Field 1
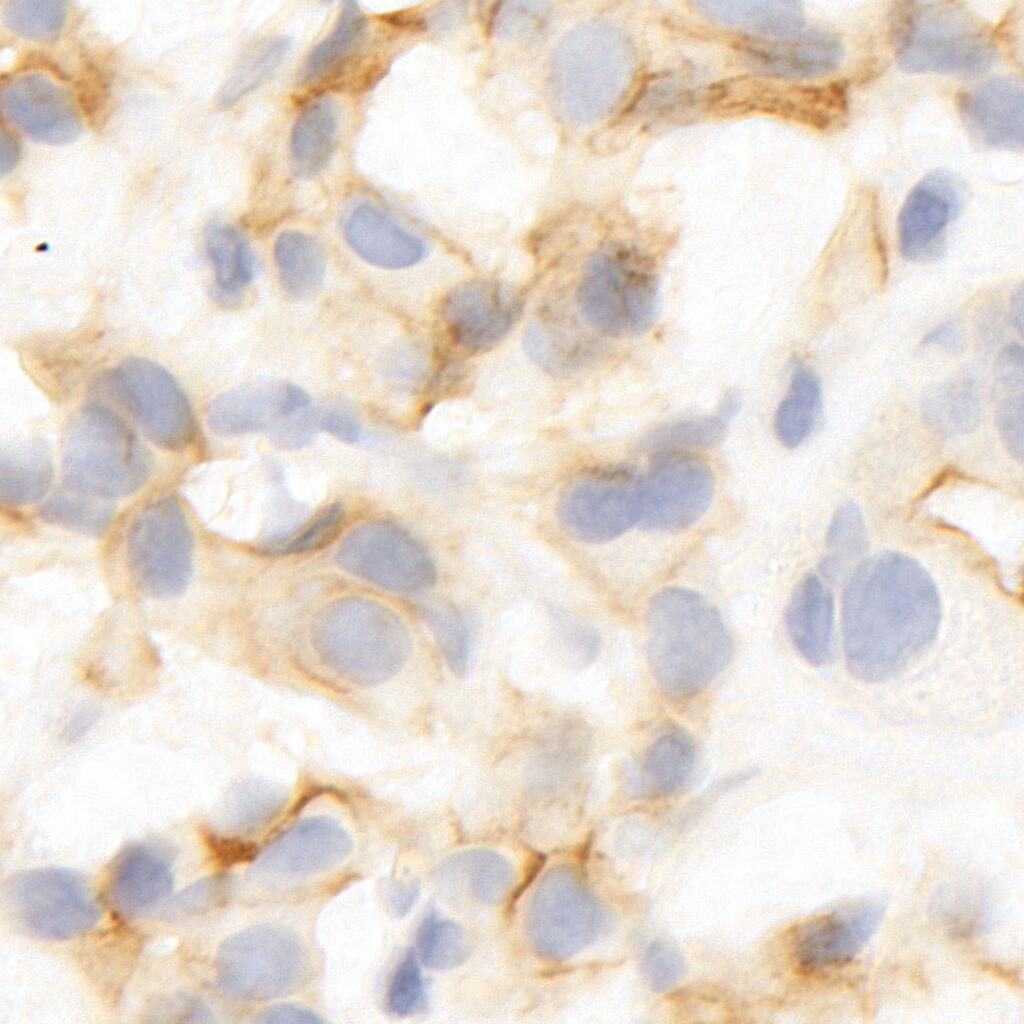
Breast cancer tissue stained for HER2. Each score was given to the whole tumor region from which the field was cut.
Region's HER2 IHC score: 1+, negative.
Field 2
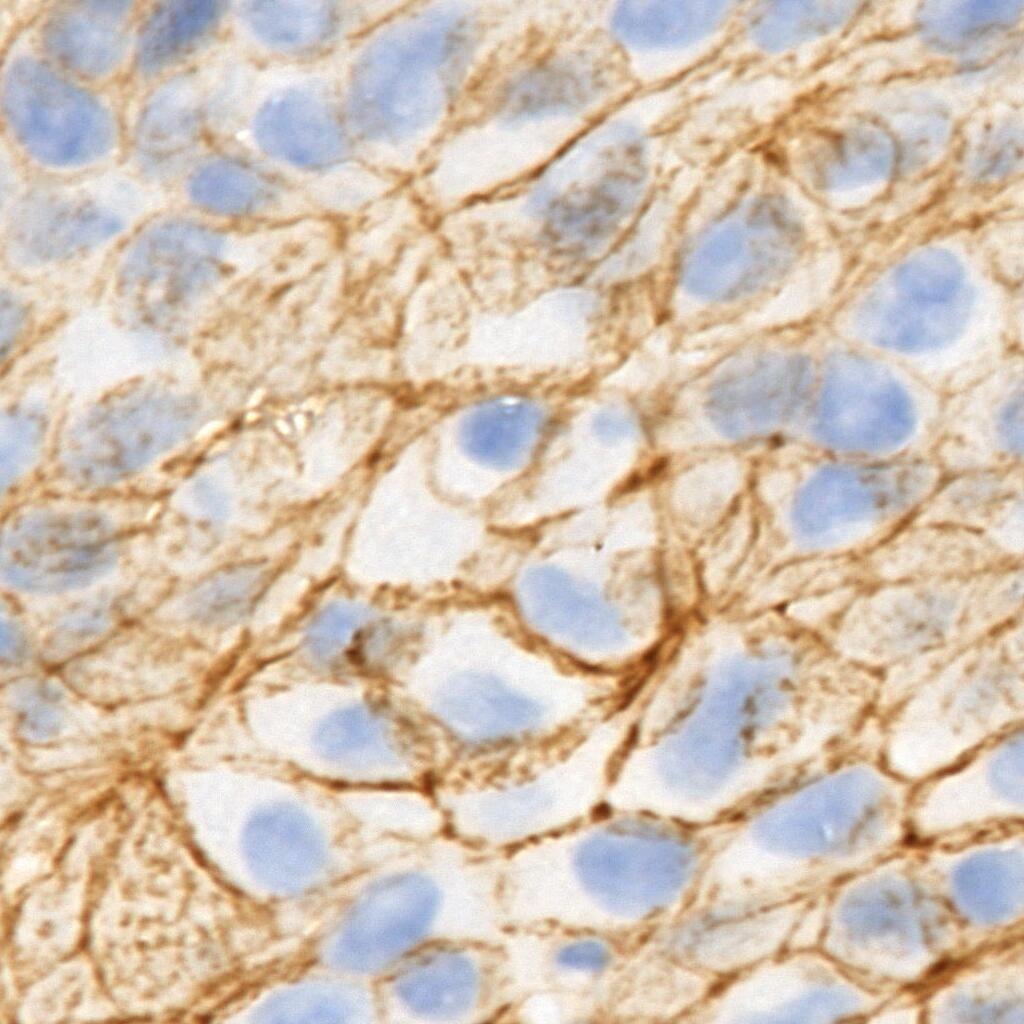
The region is equivocal for HER2 by immunohistochemistry (score 2+).
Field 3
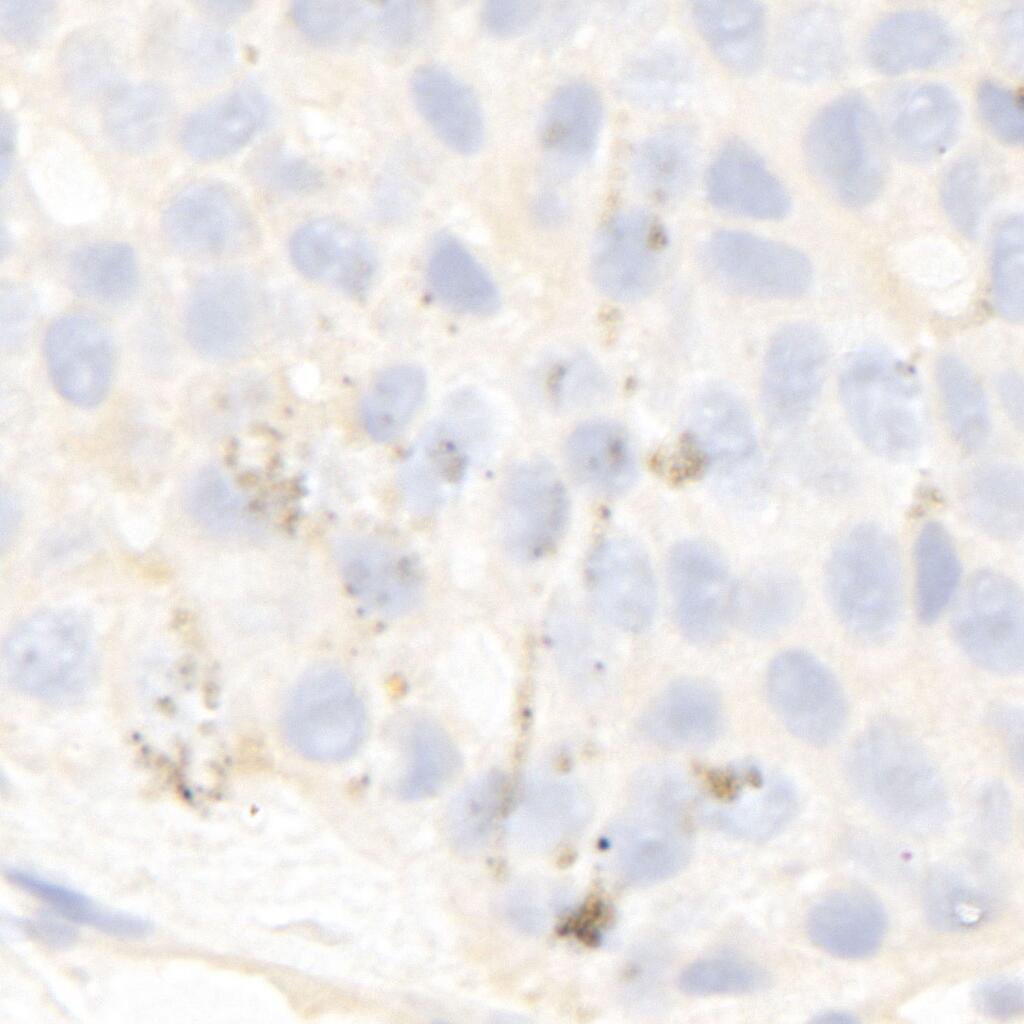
HER2 score of the region: 0, negative.
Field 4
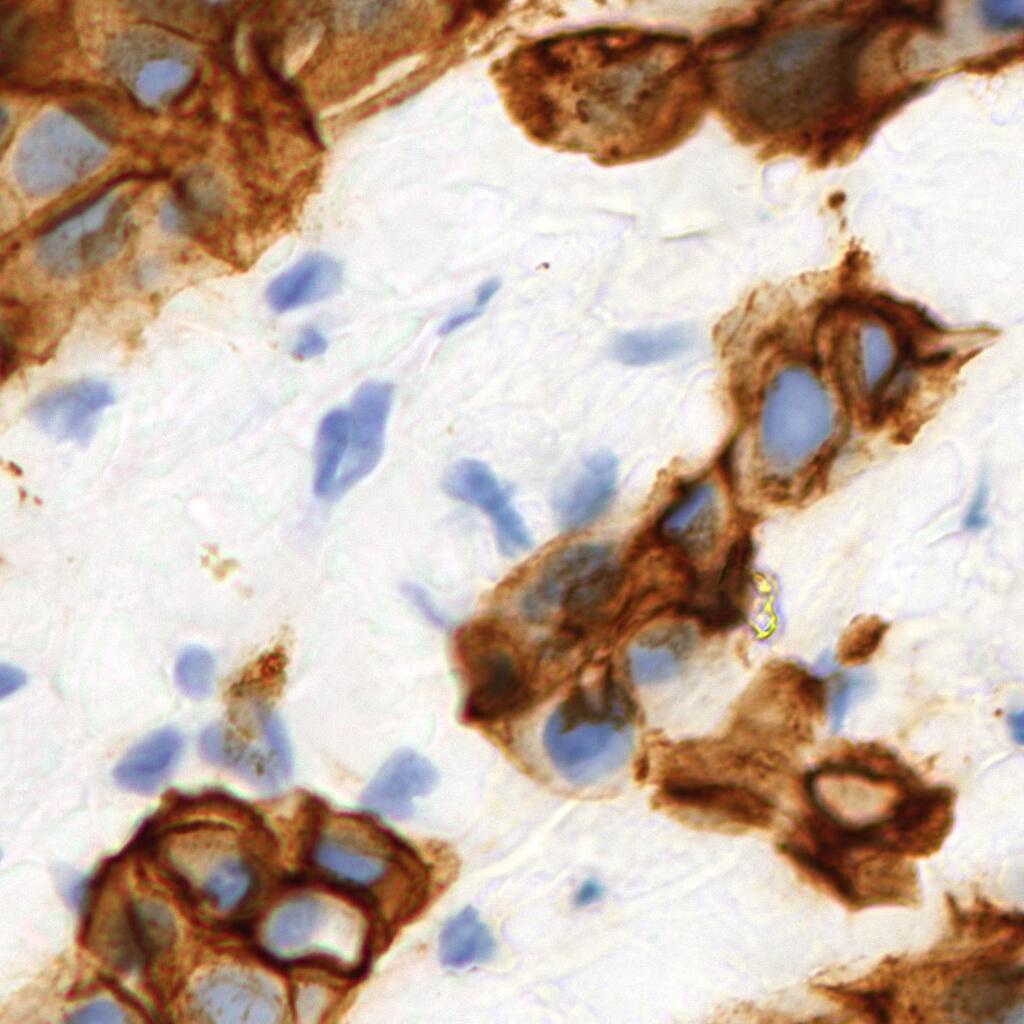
IHC score of the tumor region: 3+, positive. This score means intense, complete circumferential membrane staining in over 10% of tumor cells.